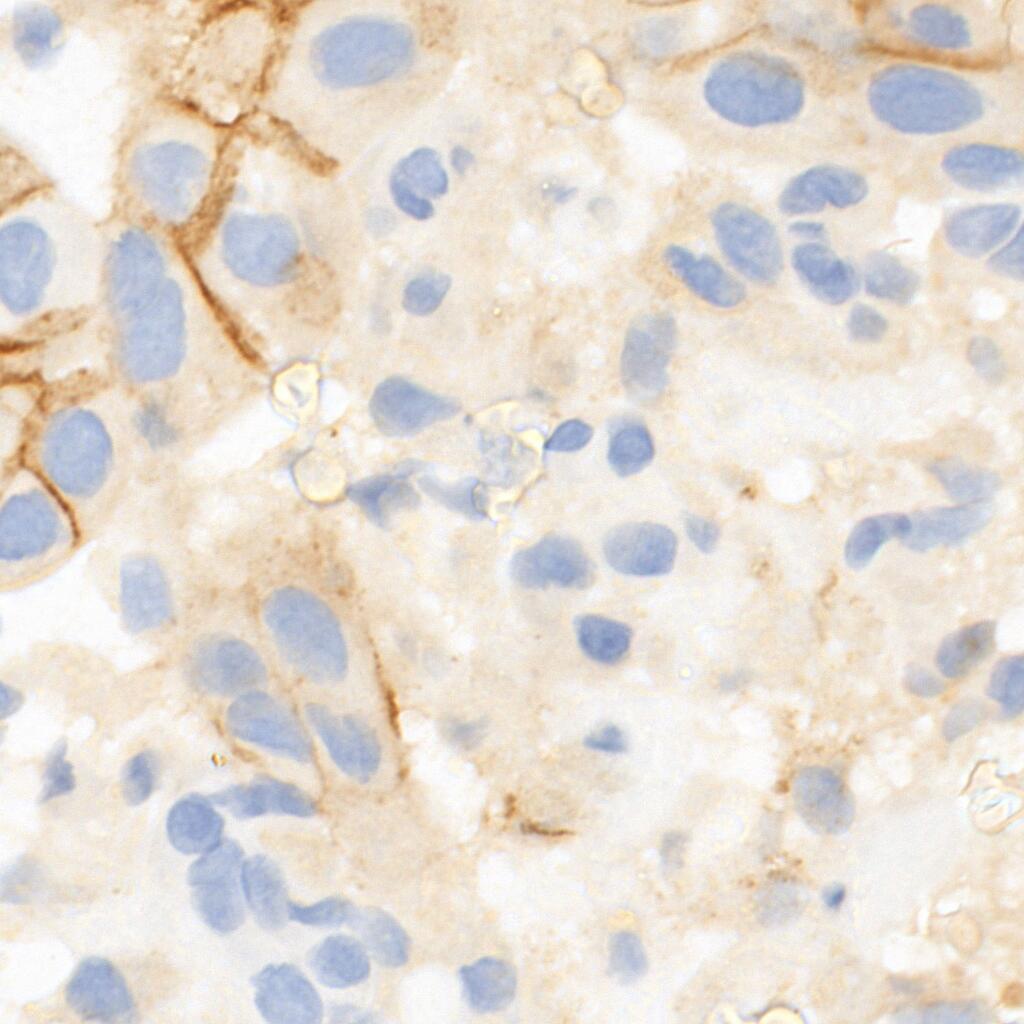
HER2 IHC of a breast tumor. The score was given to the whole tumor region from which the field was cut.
The region scores 1+, a score defined as faint or weak, incomplete membrane staining. The result is negative.